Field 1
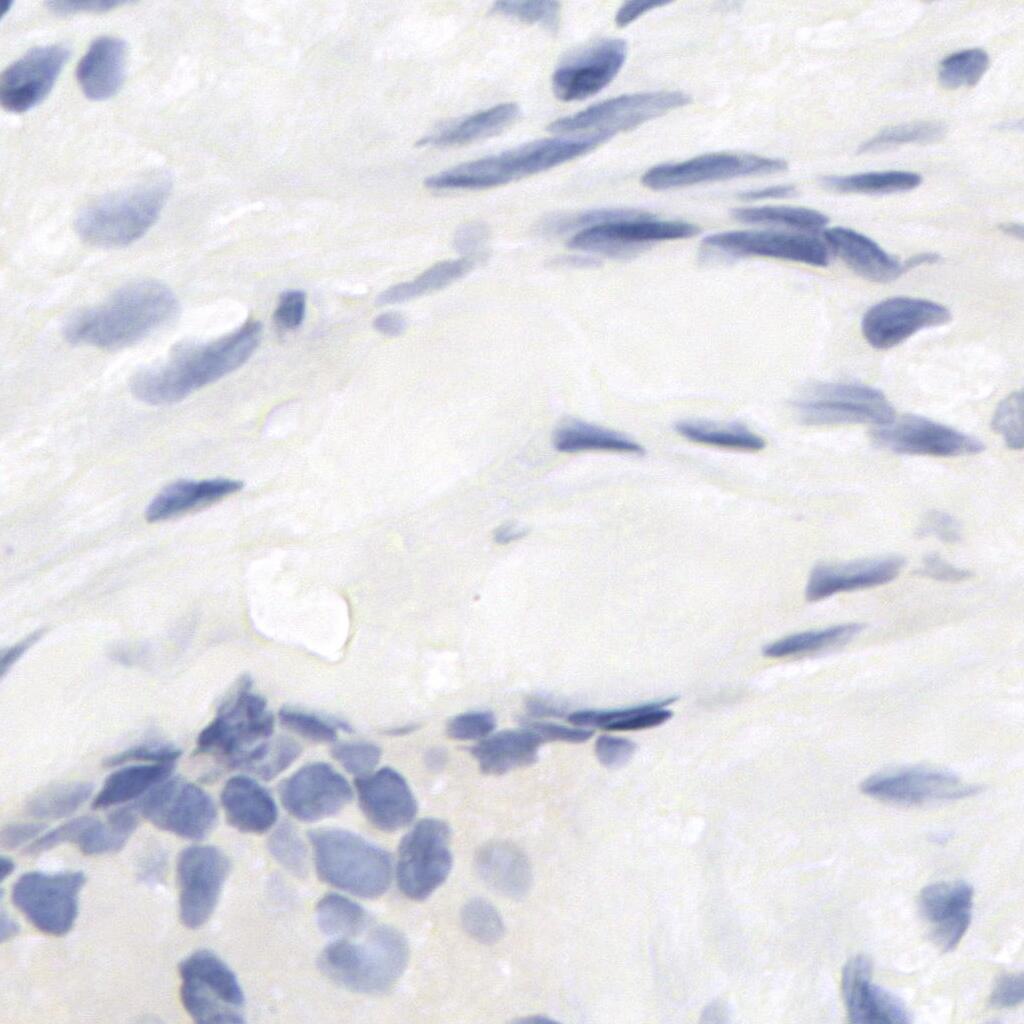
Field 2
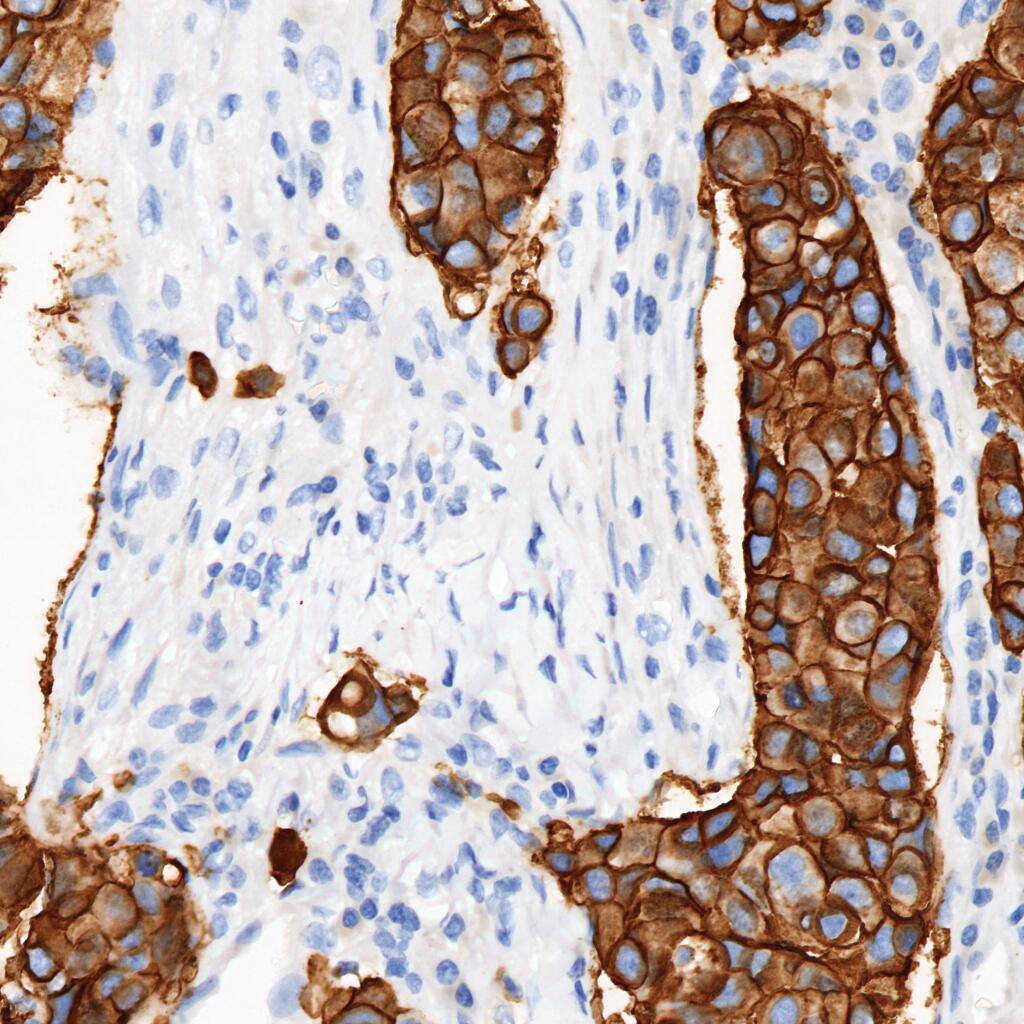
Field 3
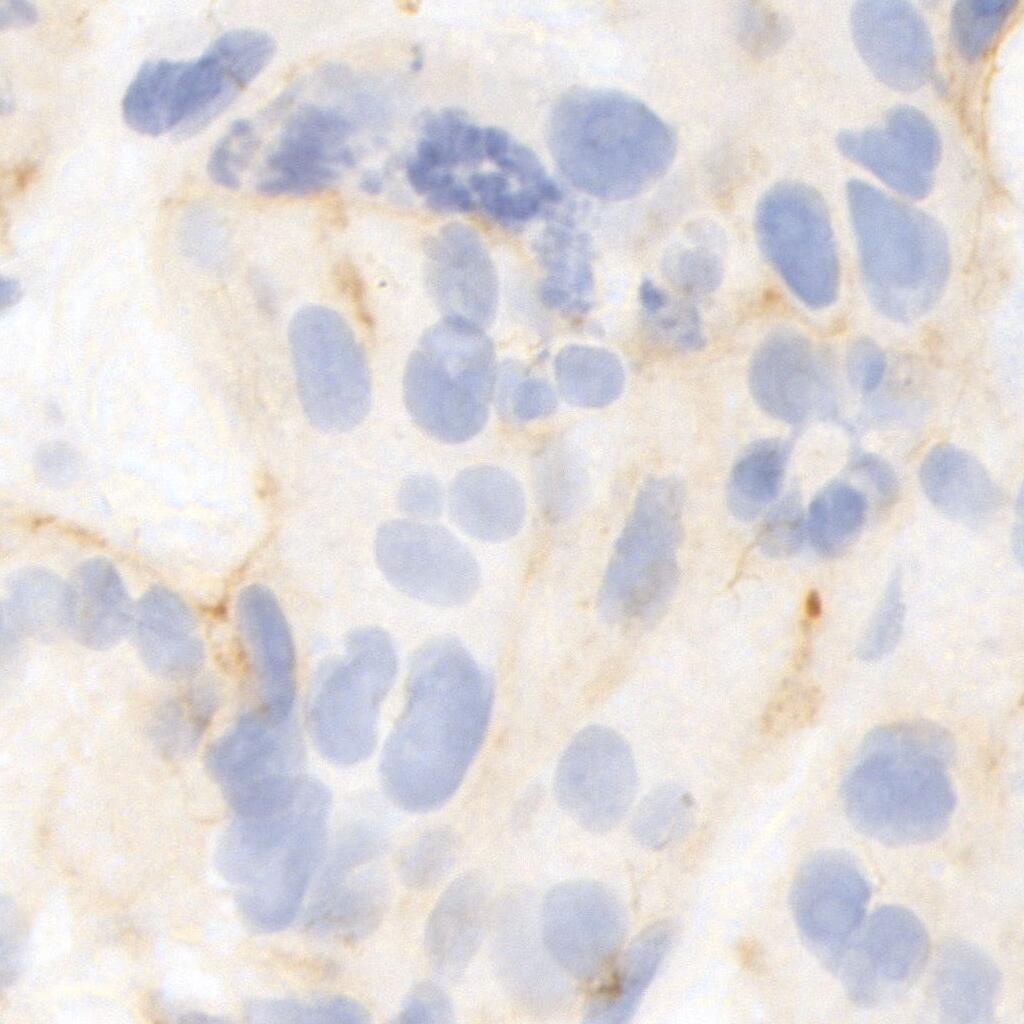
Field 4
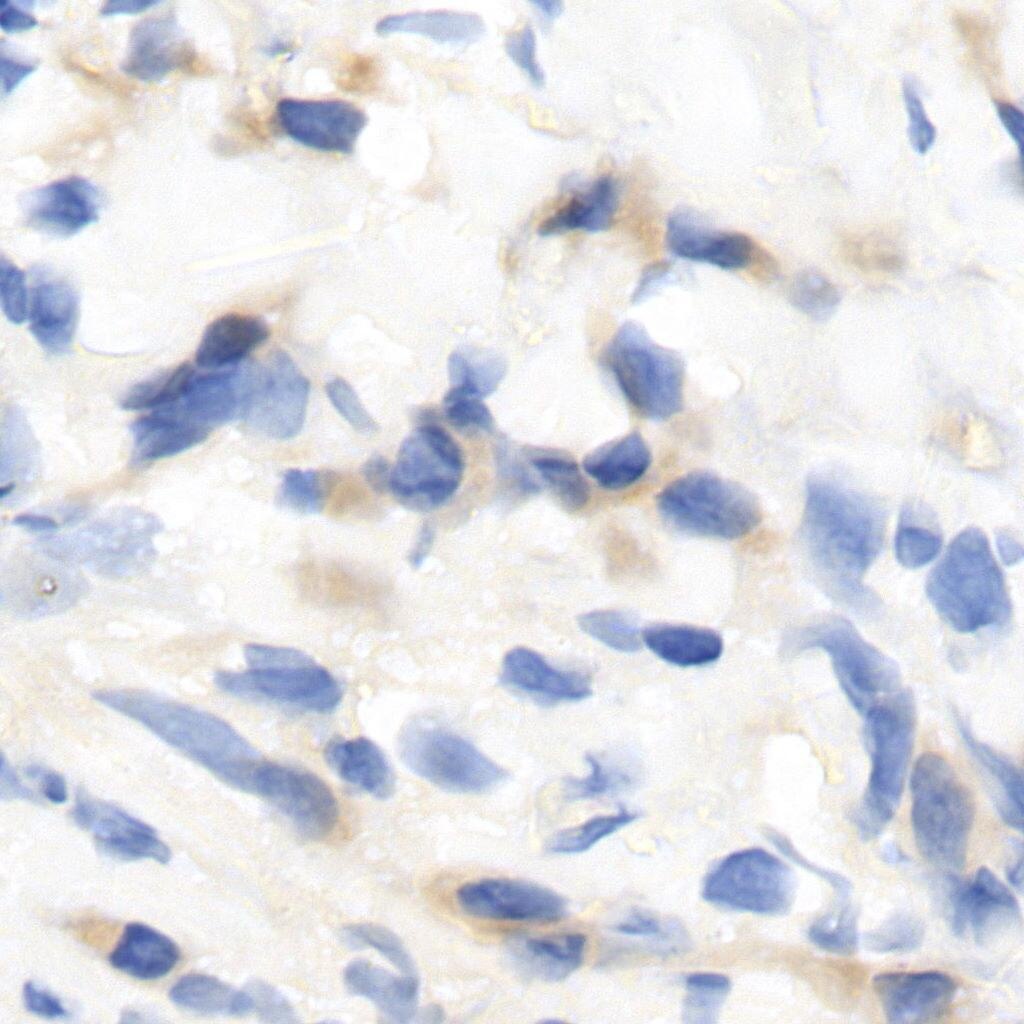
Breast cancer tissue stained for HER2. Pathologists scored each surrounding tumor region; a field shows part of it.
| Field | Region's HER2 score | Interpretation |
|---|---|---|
| 1 | 0 | negative |
| 2 | 3+ | positive |
| 3 | 1+ | negative |
| 4 | 0 | negative |